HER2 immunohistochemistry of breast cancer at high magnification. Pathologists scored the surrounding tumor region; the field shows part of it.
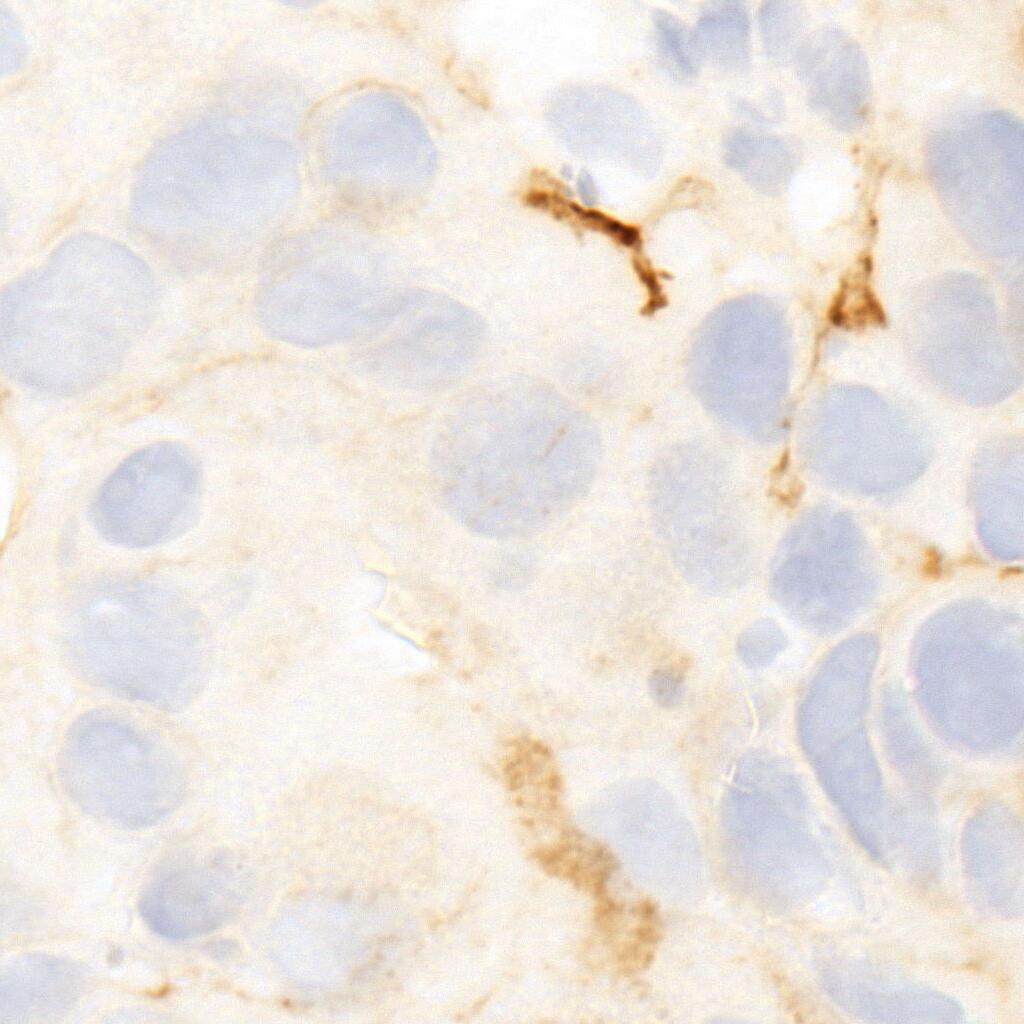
HER2 score of the region: 1+, negative.